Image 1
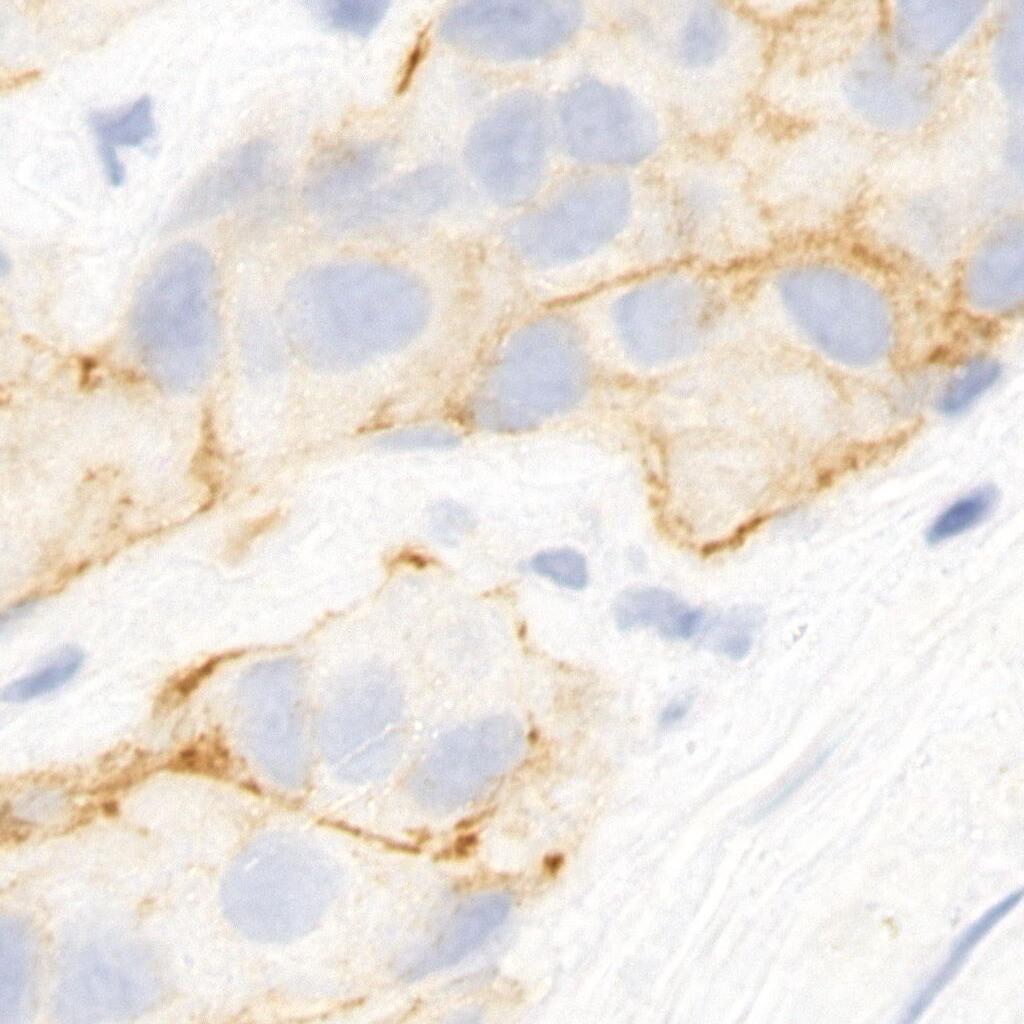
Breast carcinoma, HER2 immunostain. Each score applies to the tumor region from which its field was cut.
HER2 score of the region: 1+
Interpretation: negative
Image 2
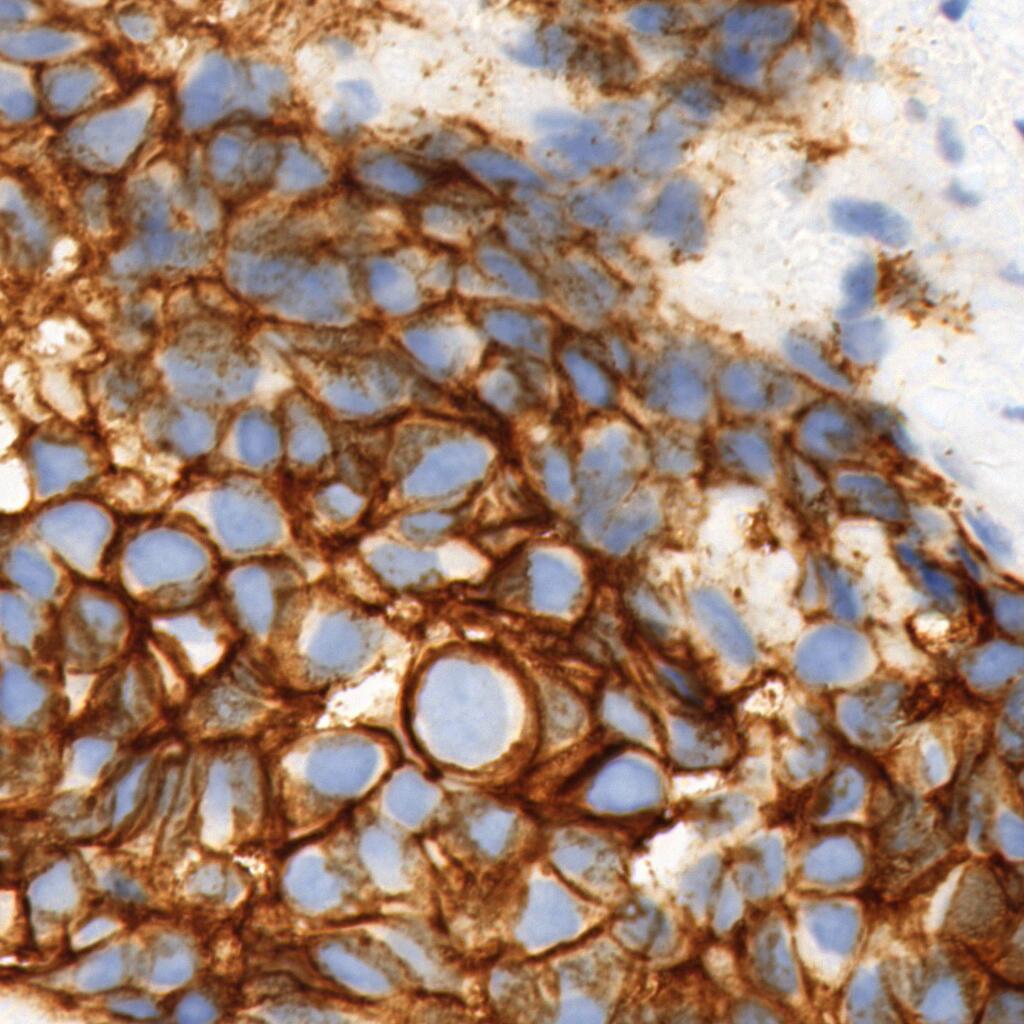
HER2 score of the region: 3+
Interpretation: positive
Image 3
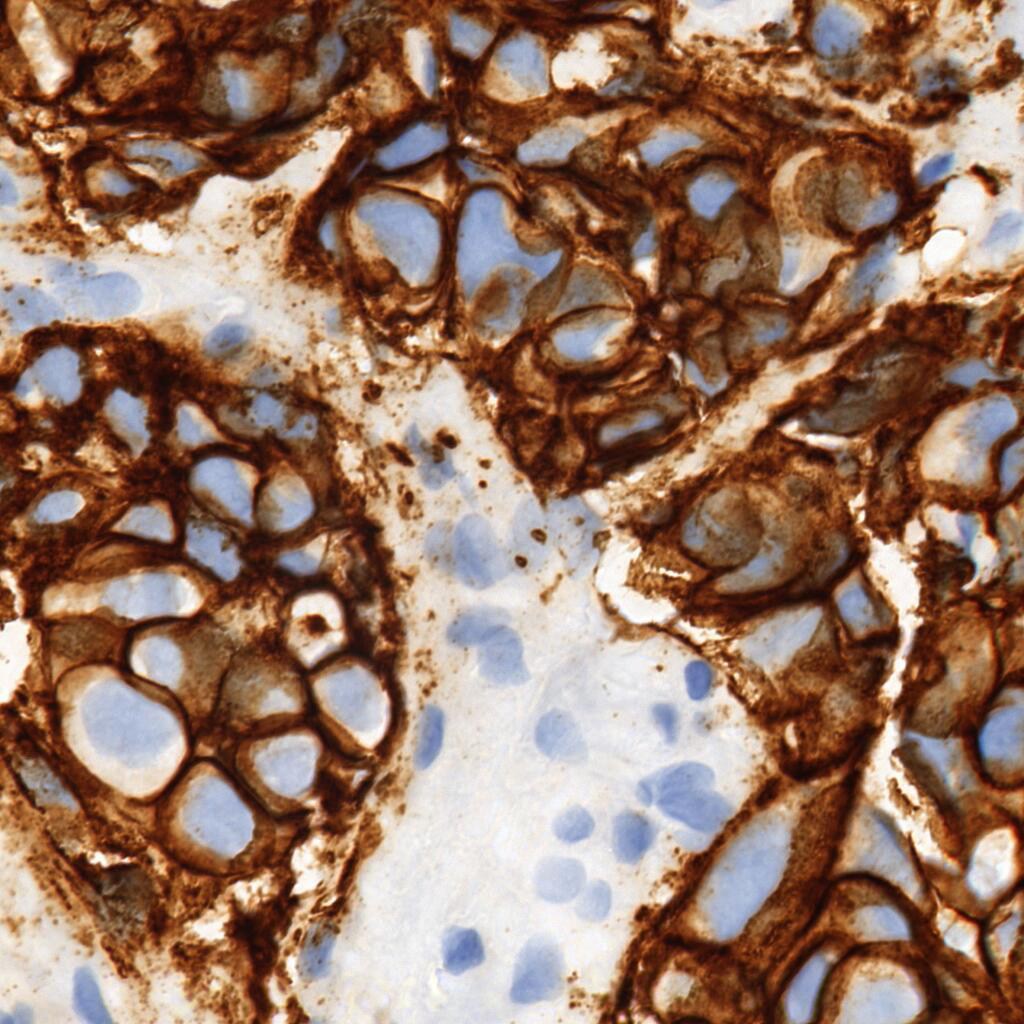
Region's HER2 IHC score: 3+
Interpretation: positive
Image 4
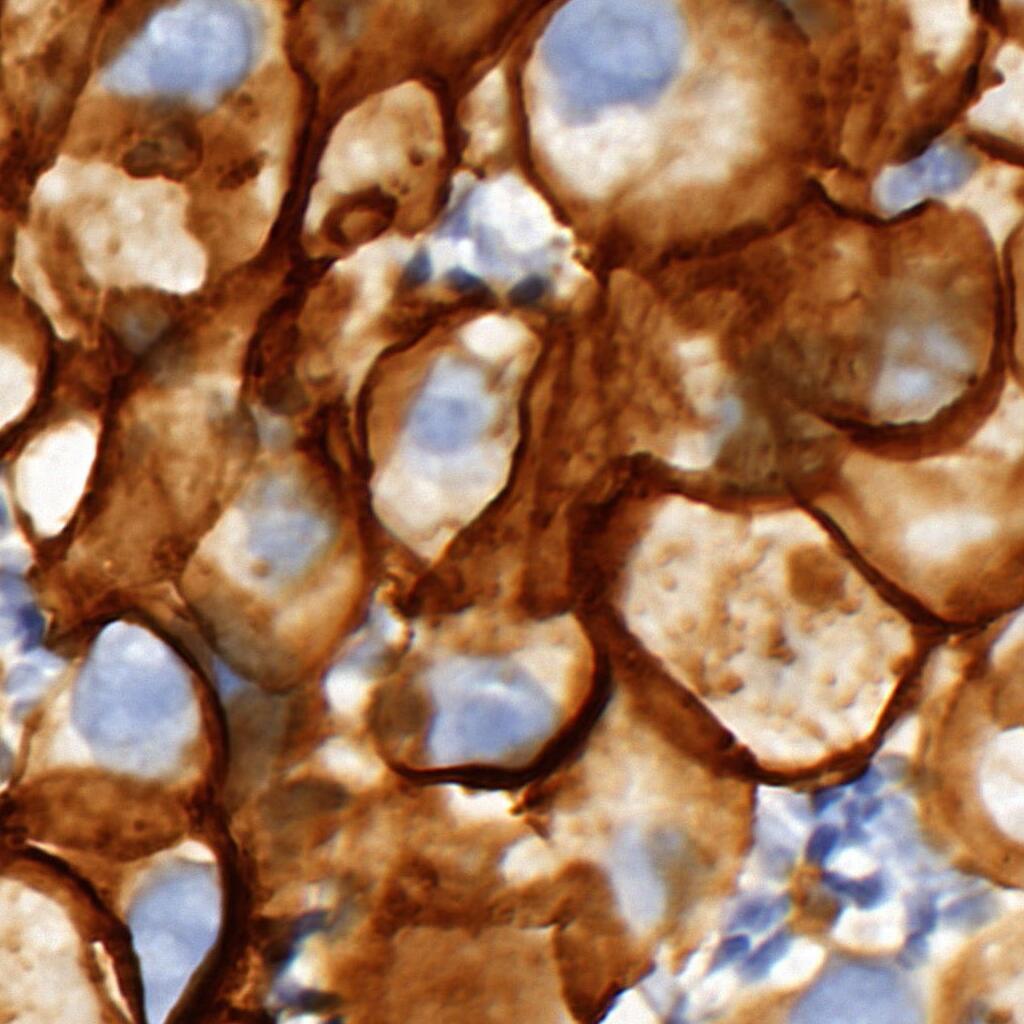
Region's HER2 IHC score: 3+
Interpretation: positive